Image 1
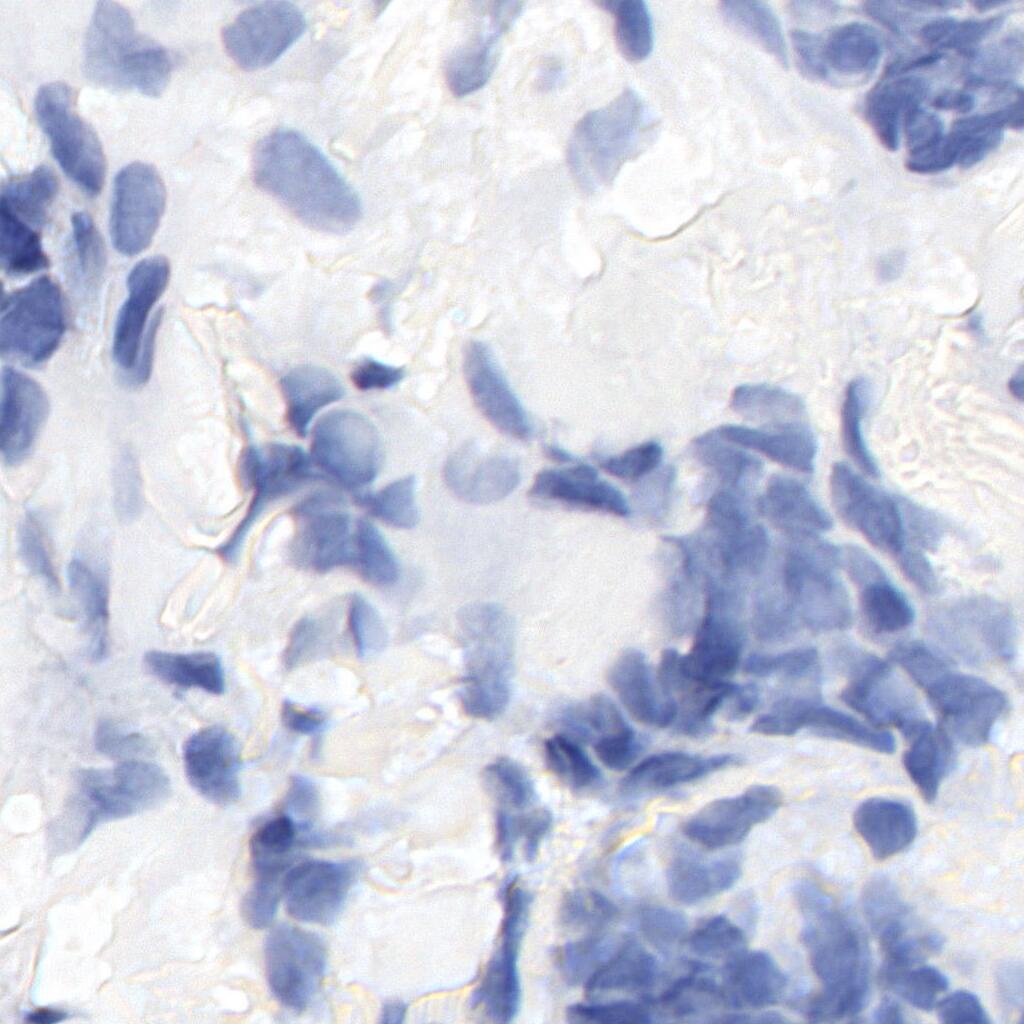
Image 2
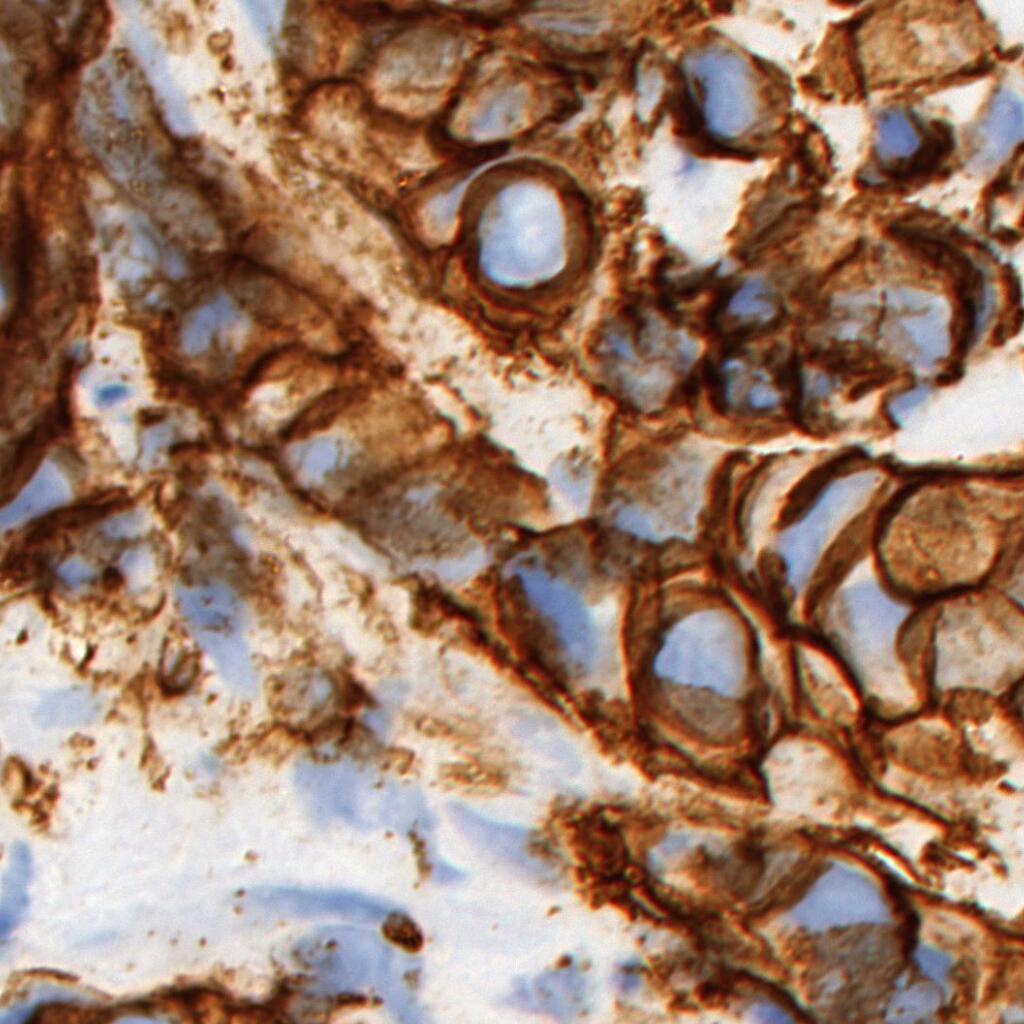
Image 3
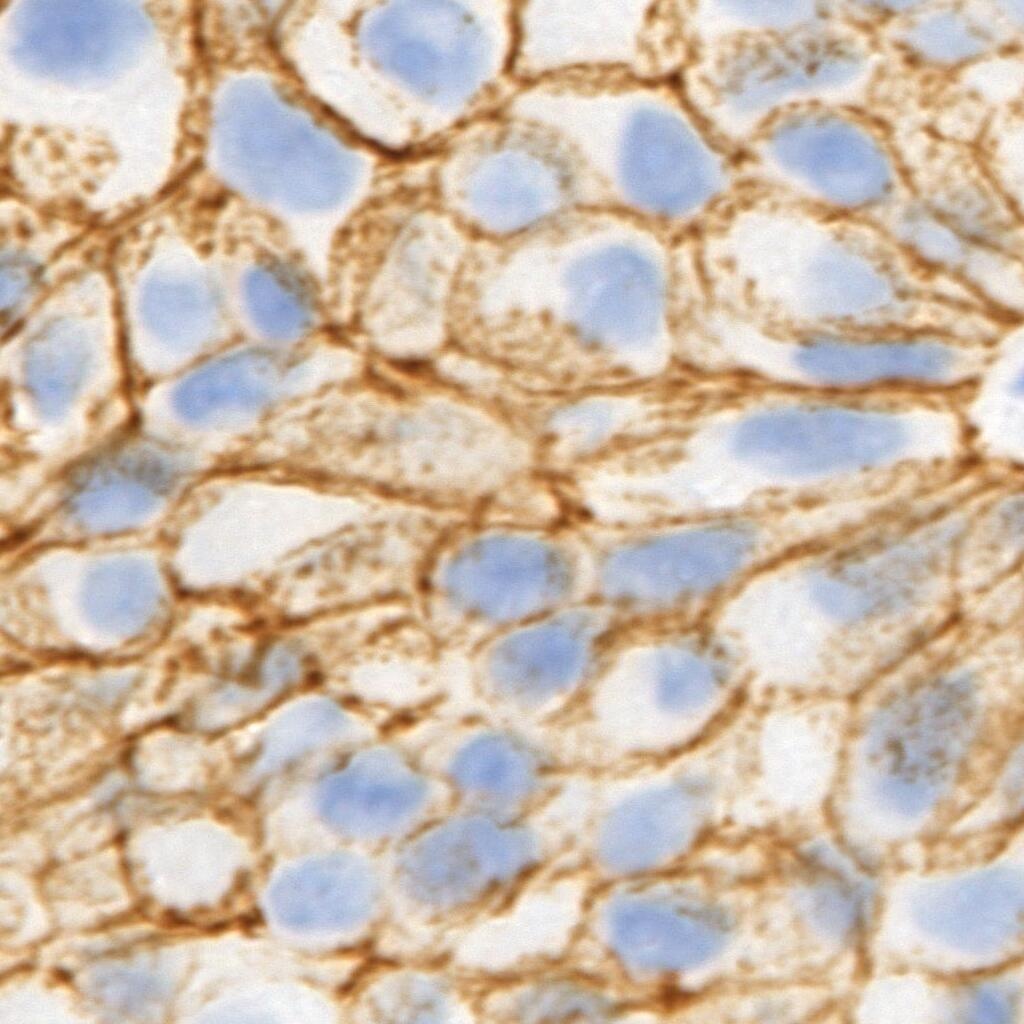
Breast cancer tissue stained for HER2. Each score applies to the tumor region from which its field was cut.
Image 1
The region is negative for HER2 by immunohistochemistry (score 0). A patient's HER2 score is read over the whole tumor, not one field.
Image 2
The region scores 3+, a score defined as strong, complete circumferential membrane staining in more than 10% of tumor cells. The result is positive.
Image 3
The region scores 2+, which is equivocal.